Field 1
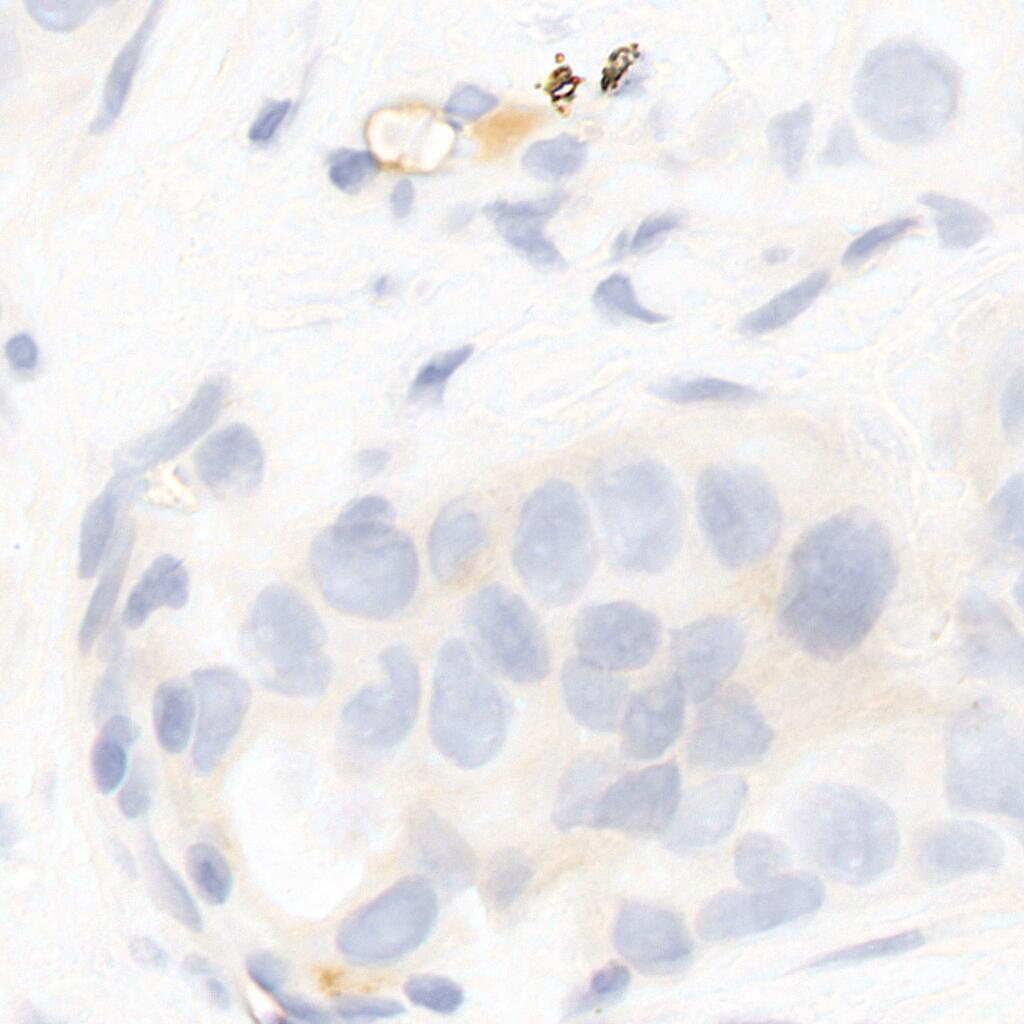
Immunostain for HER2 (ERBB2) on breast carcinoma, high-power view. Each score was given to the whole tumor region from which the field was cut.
IHC score of the tumor region: 0
Interpretation: negative
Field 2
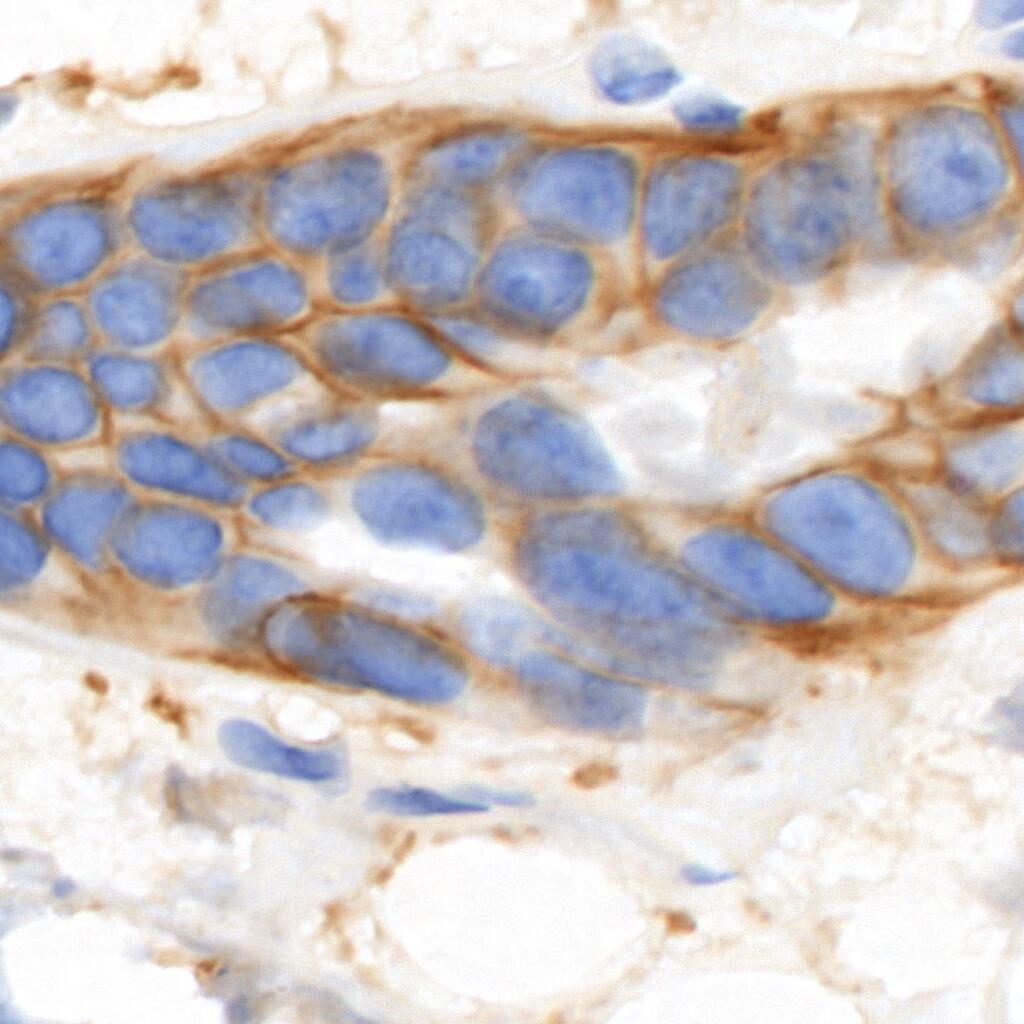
HER2 score of the region: 2+
Interpretation: equivocal